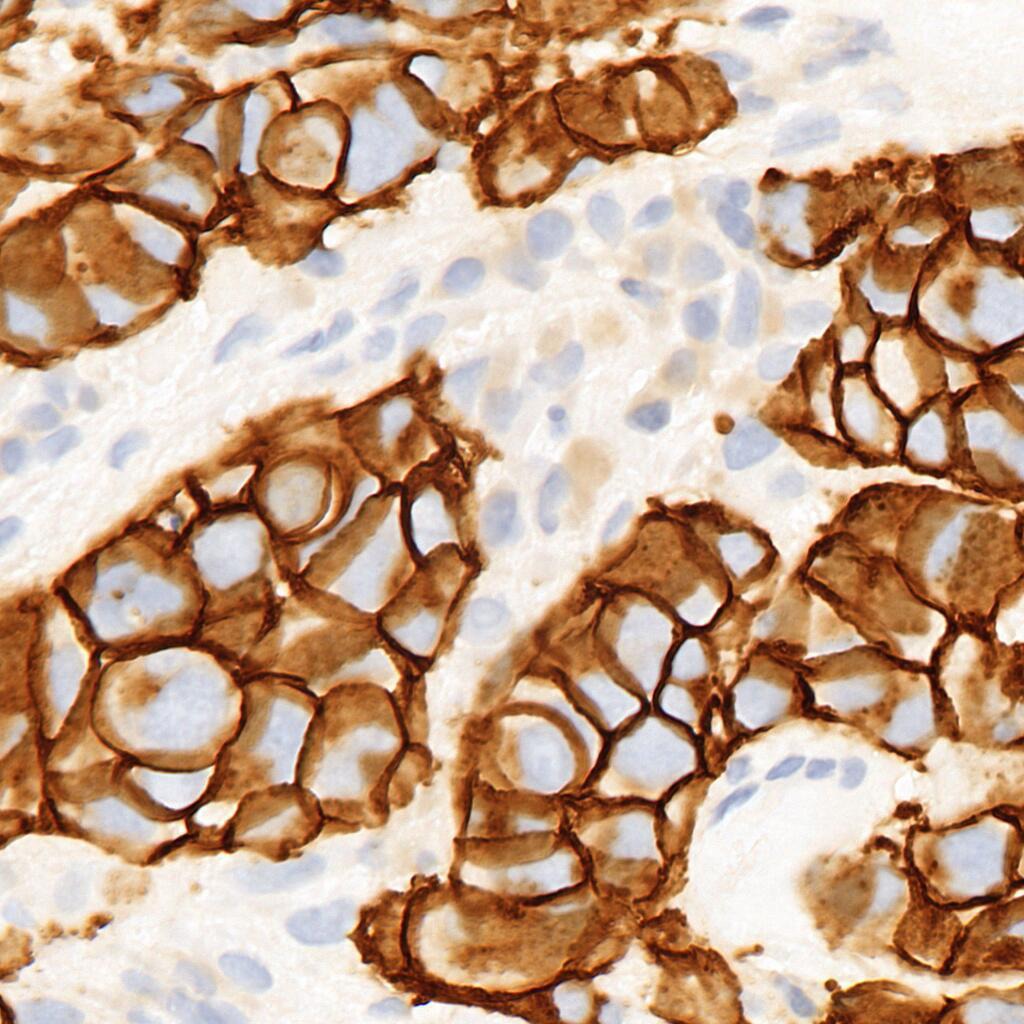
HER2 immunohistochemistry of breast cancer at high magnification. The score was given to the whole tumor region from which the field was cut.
{"region_her2_ihc_score": "3+", "interpretation": "positive"}